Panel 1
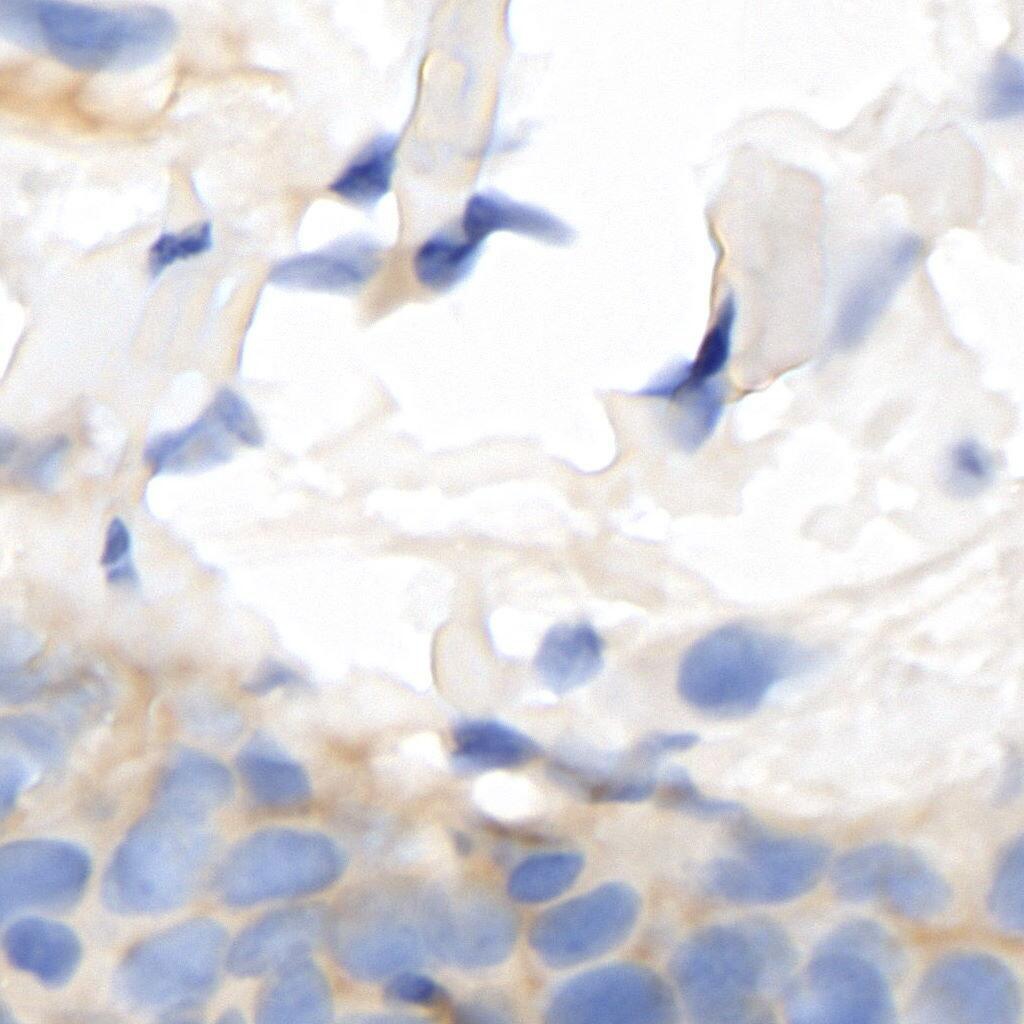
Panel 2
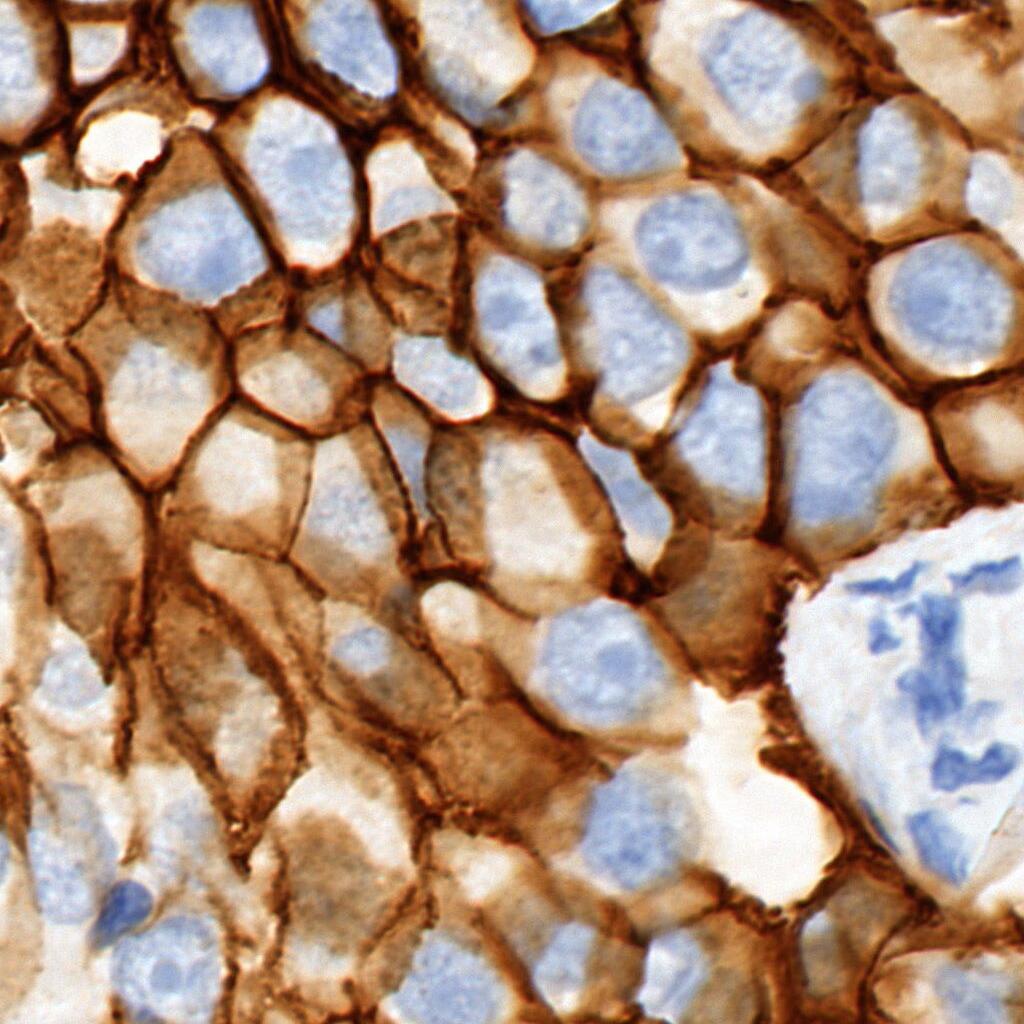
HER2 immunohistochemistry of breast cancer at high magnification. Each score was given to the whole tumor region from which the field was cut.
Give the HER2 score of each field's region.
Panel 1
HER2 score of the region: 1+ (negative).
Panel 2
The region is positive for HER2 by immunohistochemistry (score 3+).